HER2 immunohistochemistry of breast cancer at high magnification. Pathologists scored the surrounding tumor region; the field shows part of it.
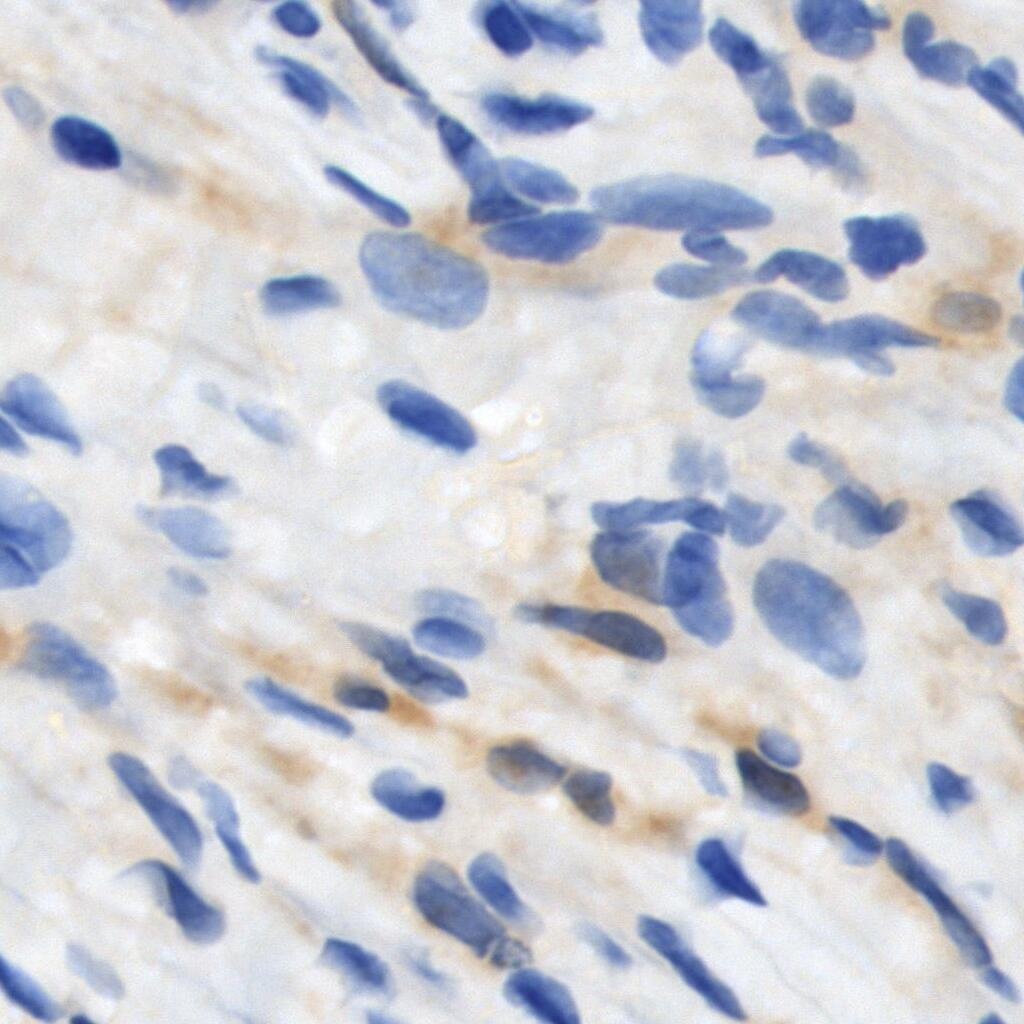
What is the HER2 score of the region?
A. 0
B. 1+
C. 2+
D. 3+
A. 0